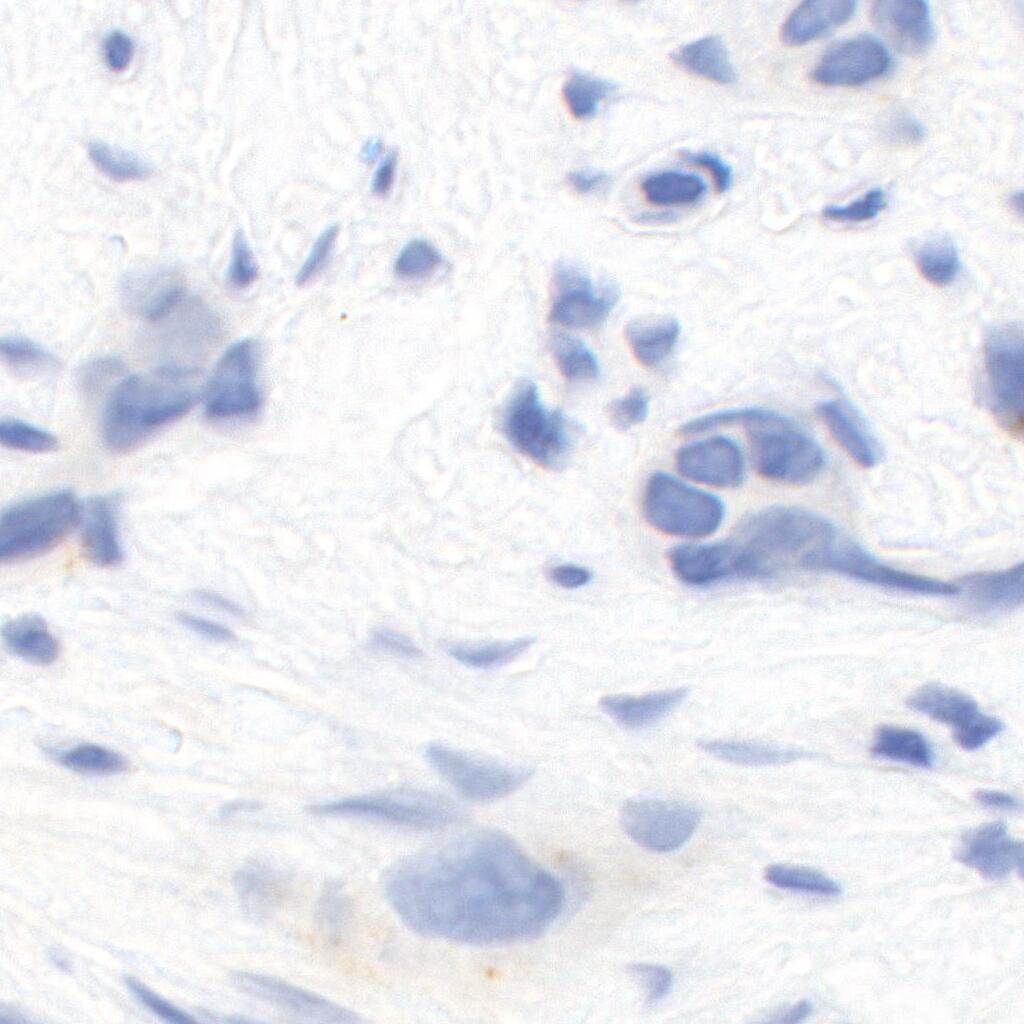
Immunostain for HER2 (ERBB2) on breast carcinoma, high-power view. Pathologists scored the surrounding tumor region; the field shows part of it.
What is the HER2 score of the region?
Region's HER2 IHC score: 0 (negative).